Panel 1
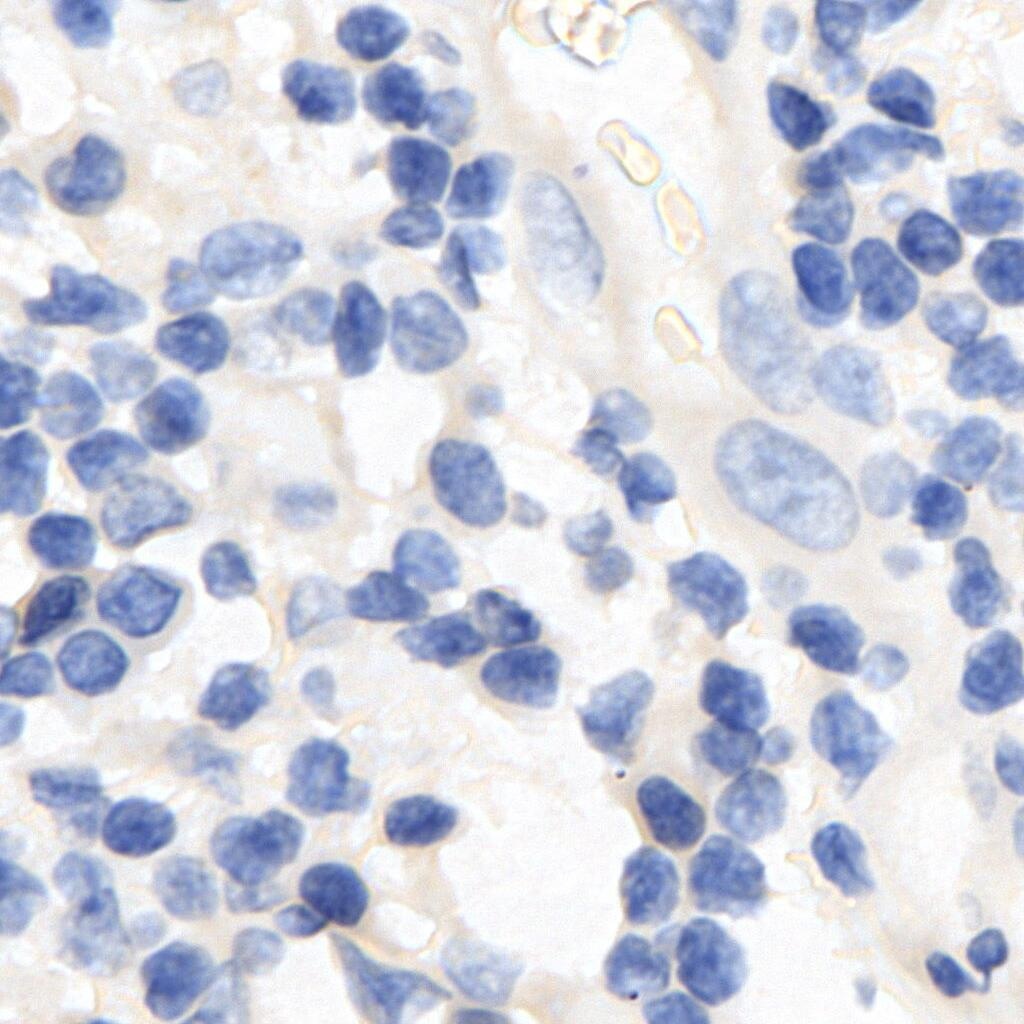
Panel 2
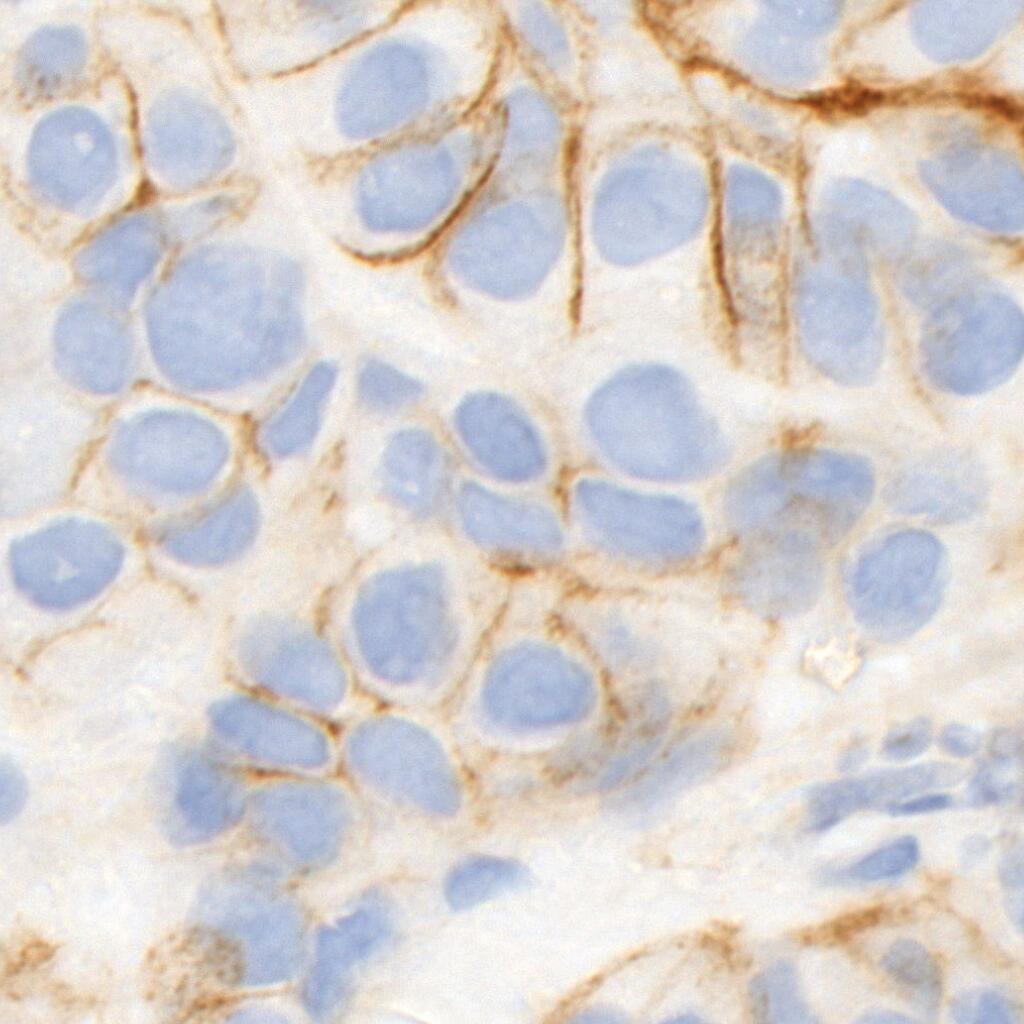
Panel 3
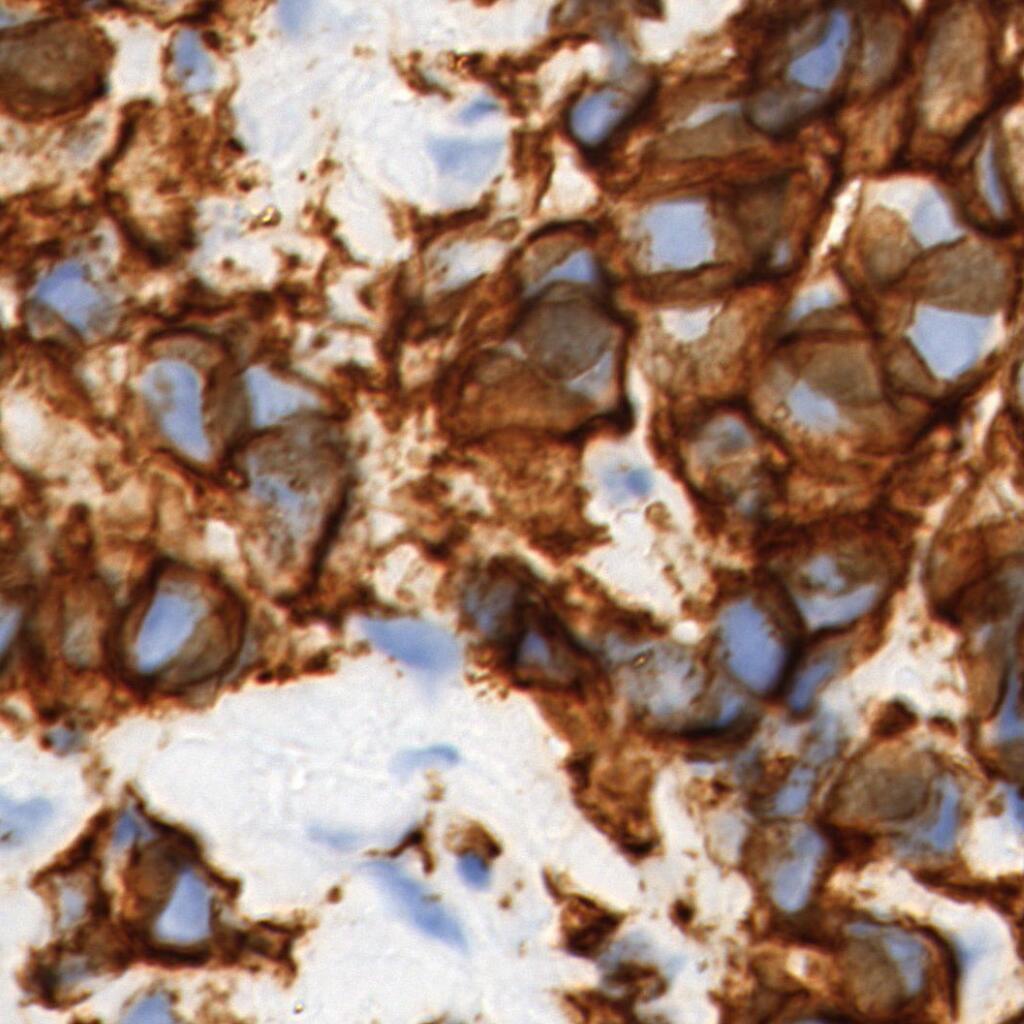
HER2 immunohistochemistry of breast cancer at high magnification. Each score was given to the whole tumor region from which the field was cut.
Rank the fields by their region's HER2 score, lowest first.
Panel 1 (0), Panel 2 (1+), Panel 3 (3+).
Panel 1: negative.
Panel 2: negative.
Panel 3: positive.